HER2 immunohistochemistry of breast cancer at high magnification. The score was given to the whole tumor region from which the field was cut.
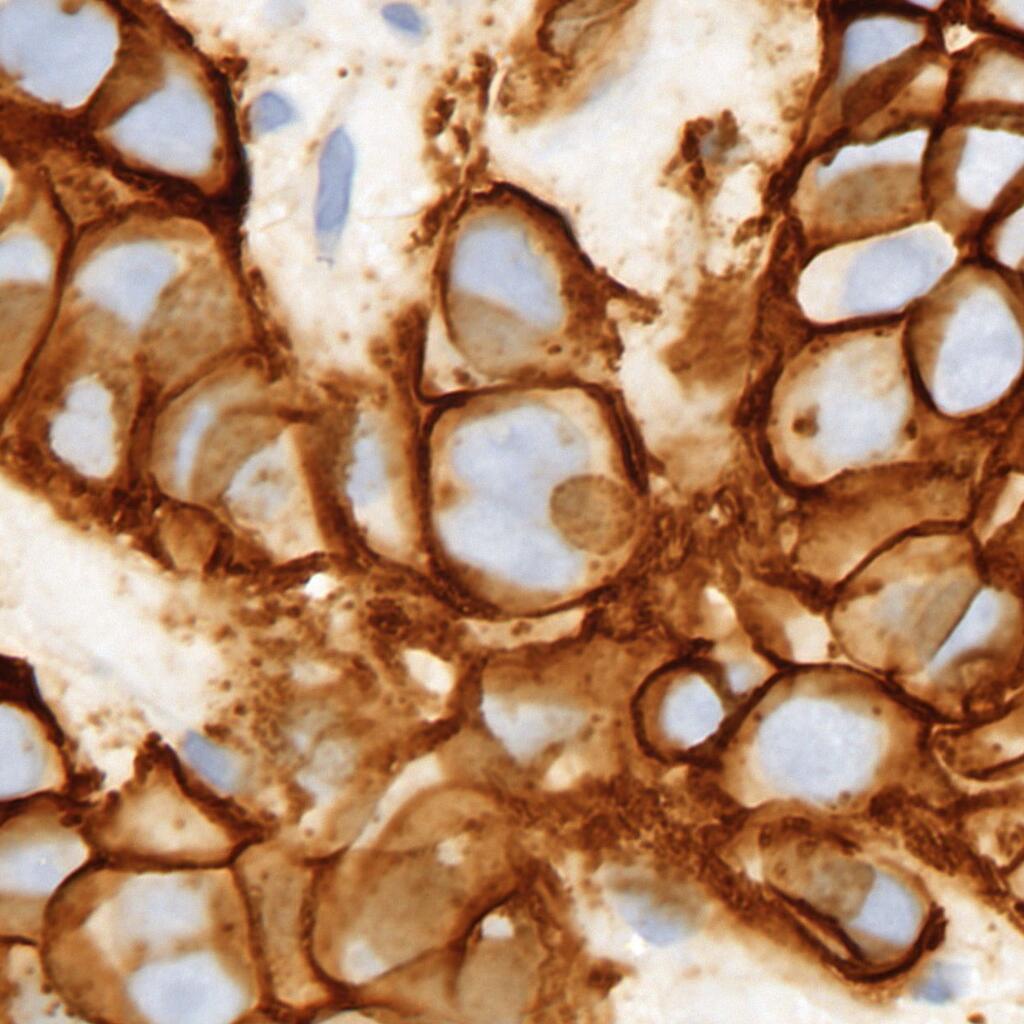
Region's HER2 IHC score: 3+, positive.